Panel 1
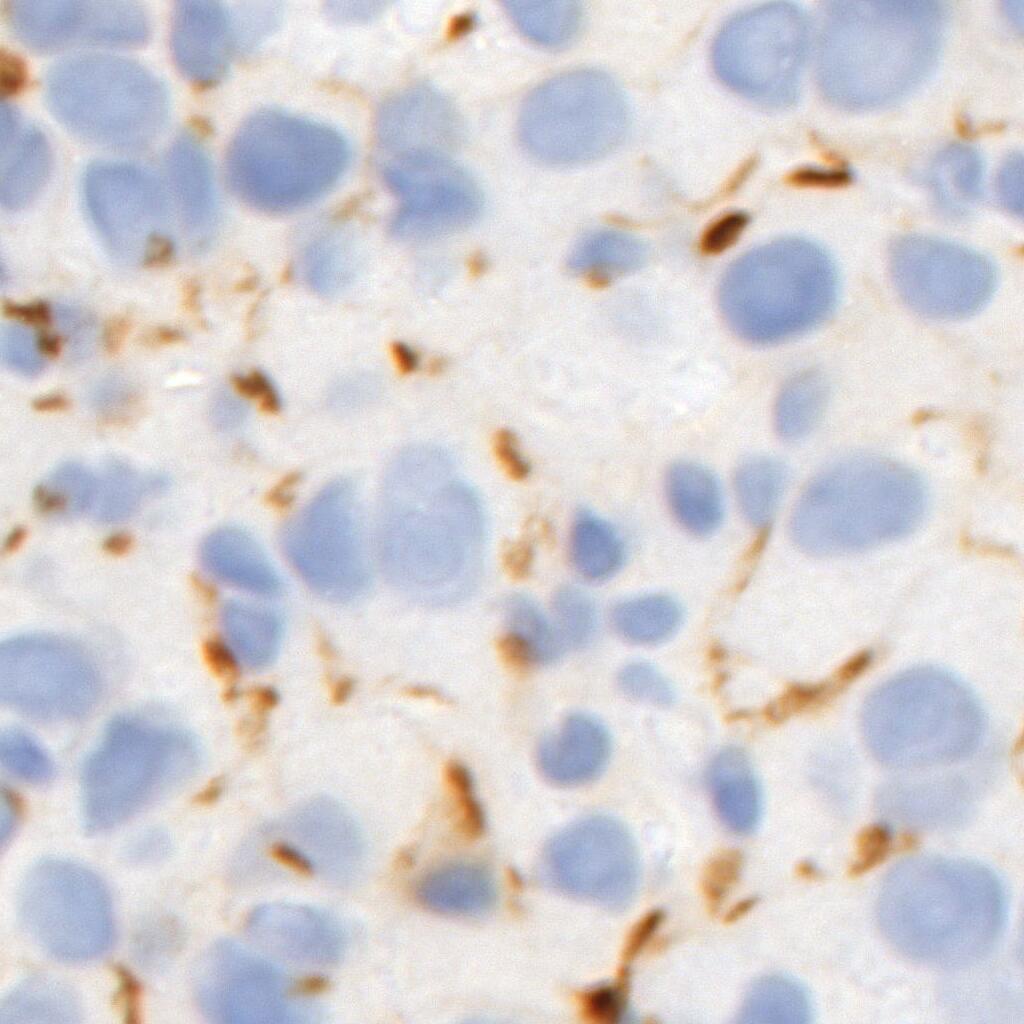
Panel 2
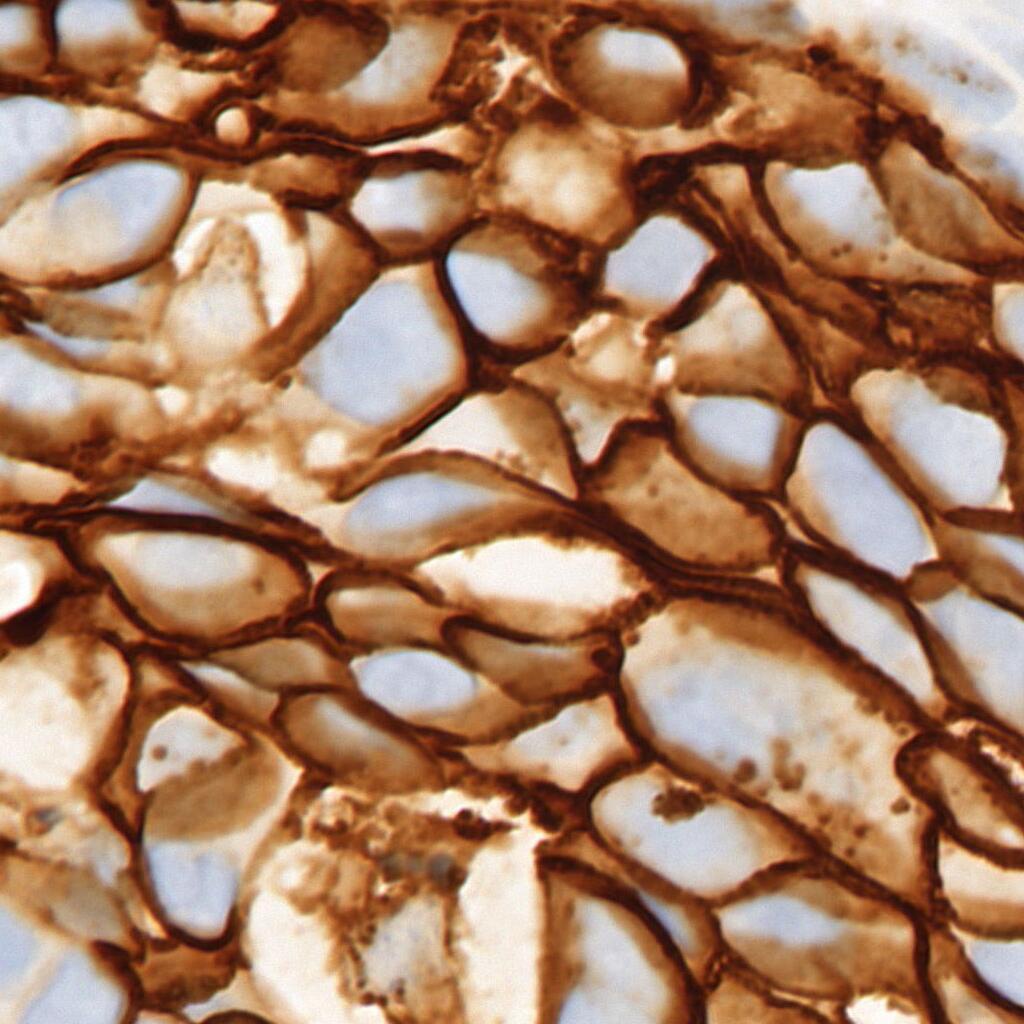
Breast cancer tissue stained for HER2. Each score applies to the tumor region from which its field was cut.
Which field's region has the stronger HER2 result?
The region of Panel 2 (3+) scores higher than the region of Panel 1 (1+).
Panel 1: negative.
Panel 2: positive.